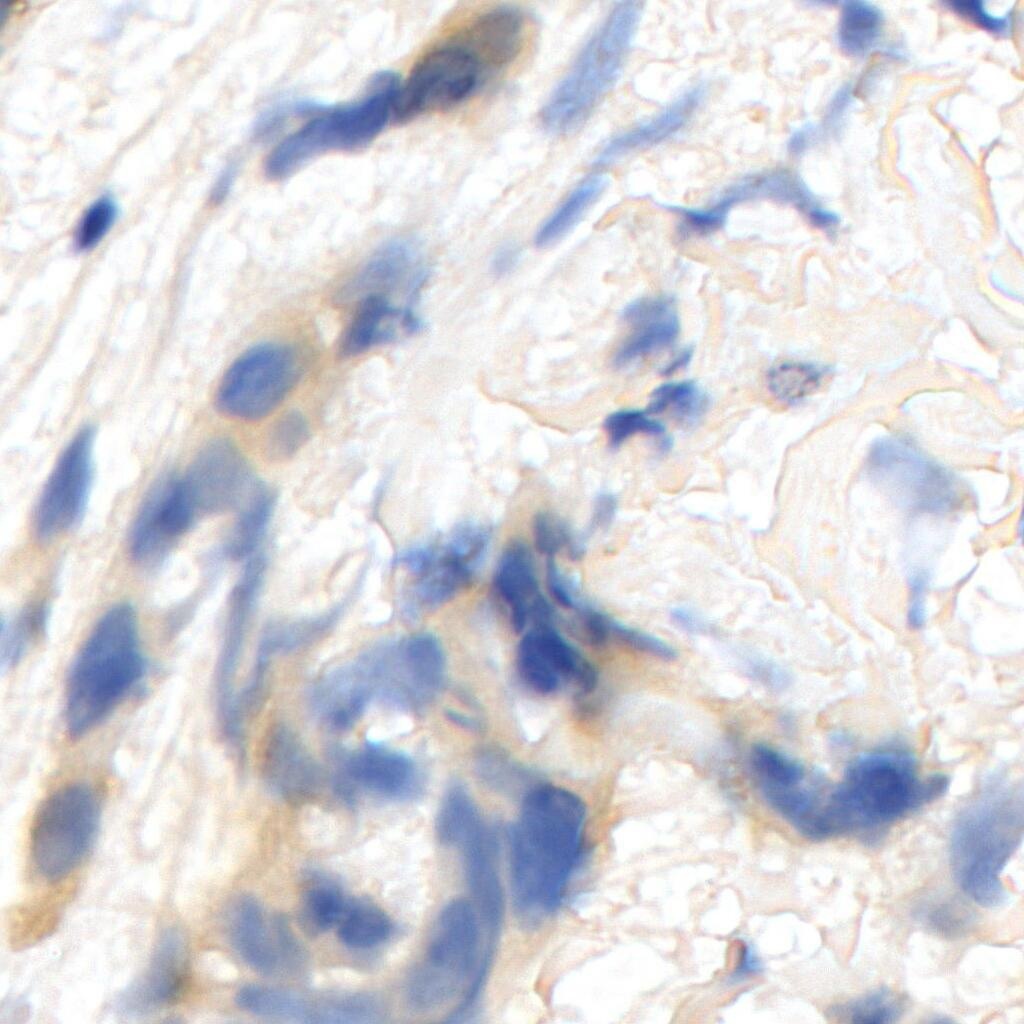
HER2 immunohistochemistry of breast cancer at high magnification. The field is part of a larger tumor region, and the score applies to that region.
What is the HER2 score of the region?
Region's HER2 IHC score: 0 (negative).